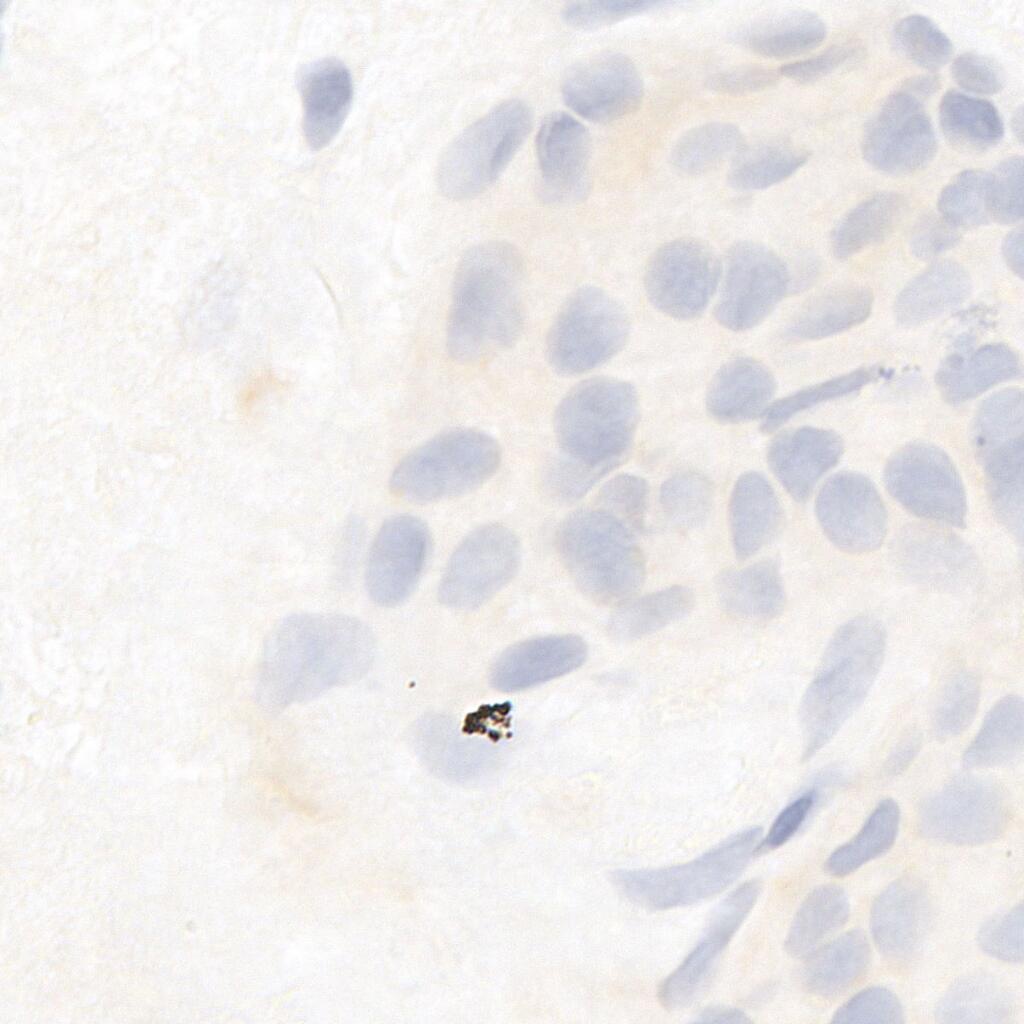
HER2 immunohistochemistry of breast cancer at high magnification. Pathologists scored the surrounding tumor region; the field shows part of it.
IHC score of the tumor region: 0, negative.